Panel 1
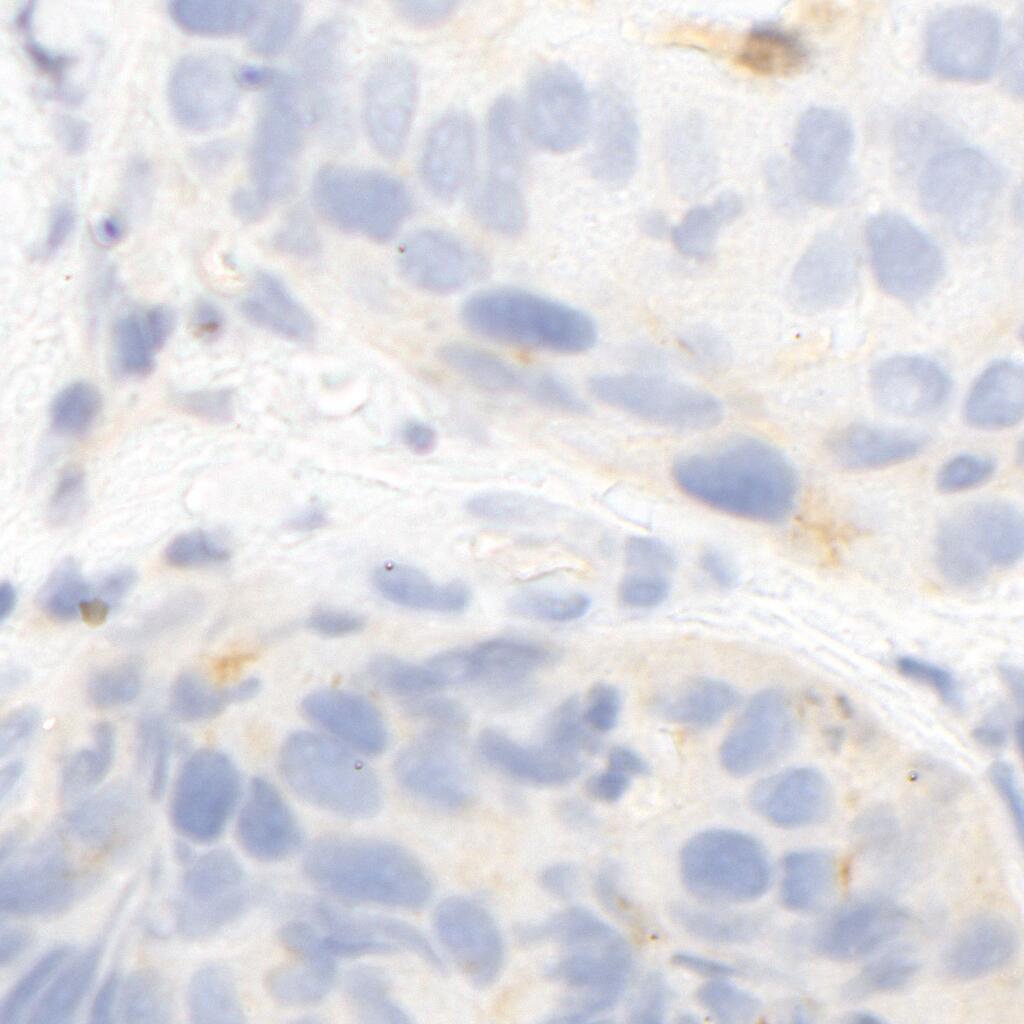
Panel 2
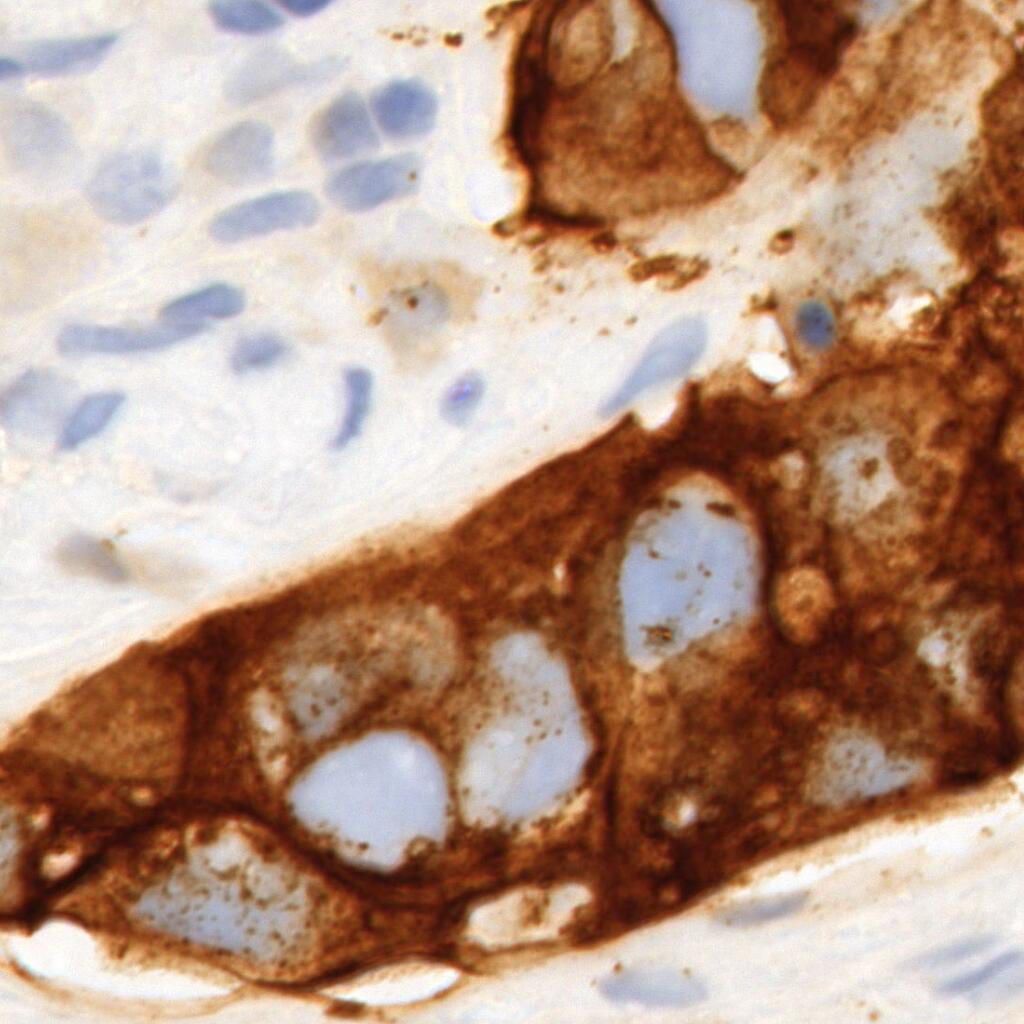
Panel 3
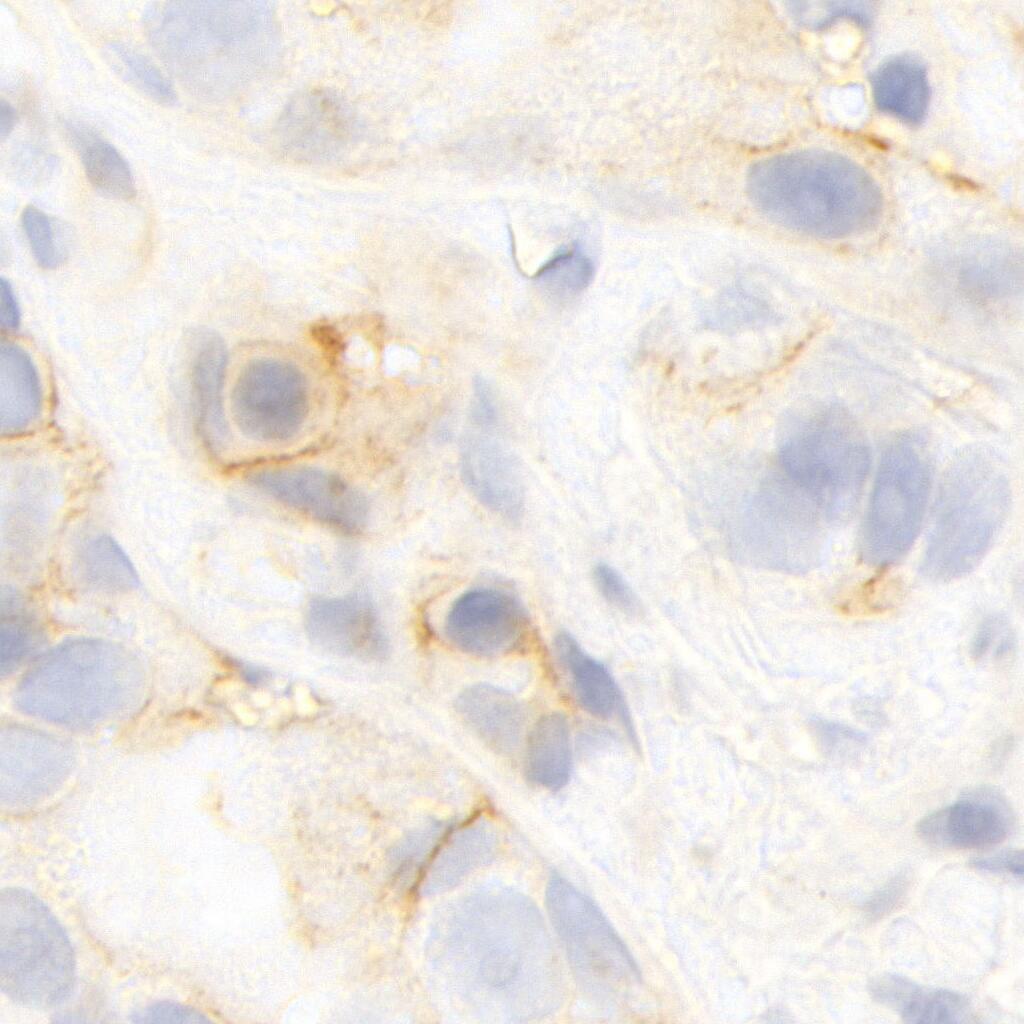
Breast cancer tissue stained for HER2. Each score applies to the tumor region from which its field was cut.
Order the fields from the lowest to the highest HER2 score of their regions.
Panel 1 (0), Panel 3 (1+), Panel 2 (3+).
Panel 1: negative.
Panel 2: positive.
Panel 3: negative.